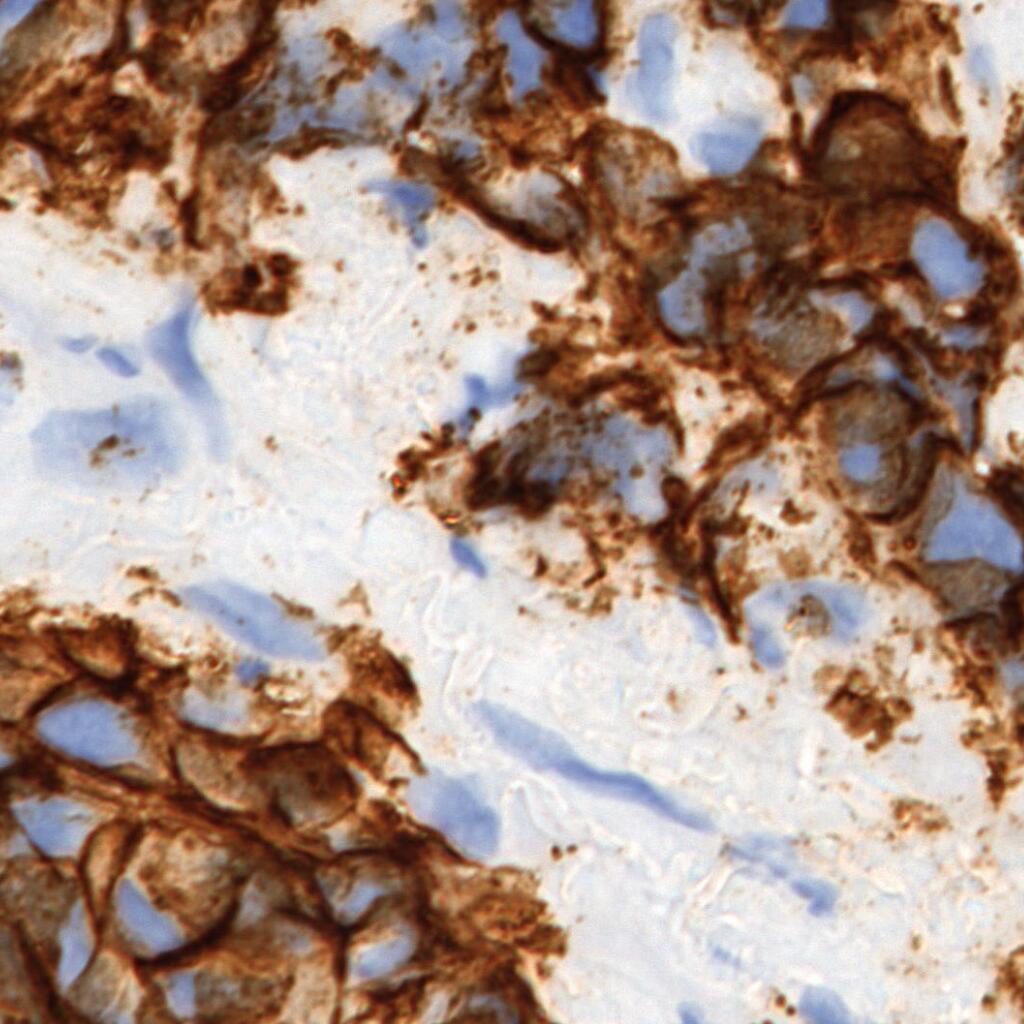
Immunostain for HER2 (ERBB2) on breast carcinoma, high-power view.
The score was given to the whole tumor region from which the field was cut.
HER2 score of the region: 3+ (positive). One field does not decide a patient's score, which is read over all tumor cells in the specimen.